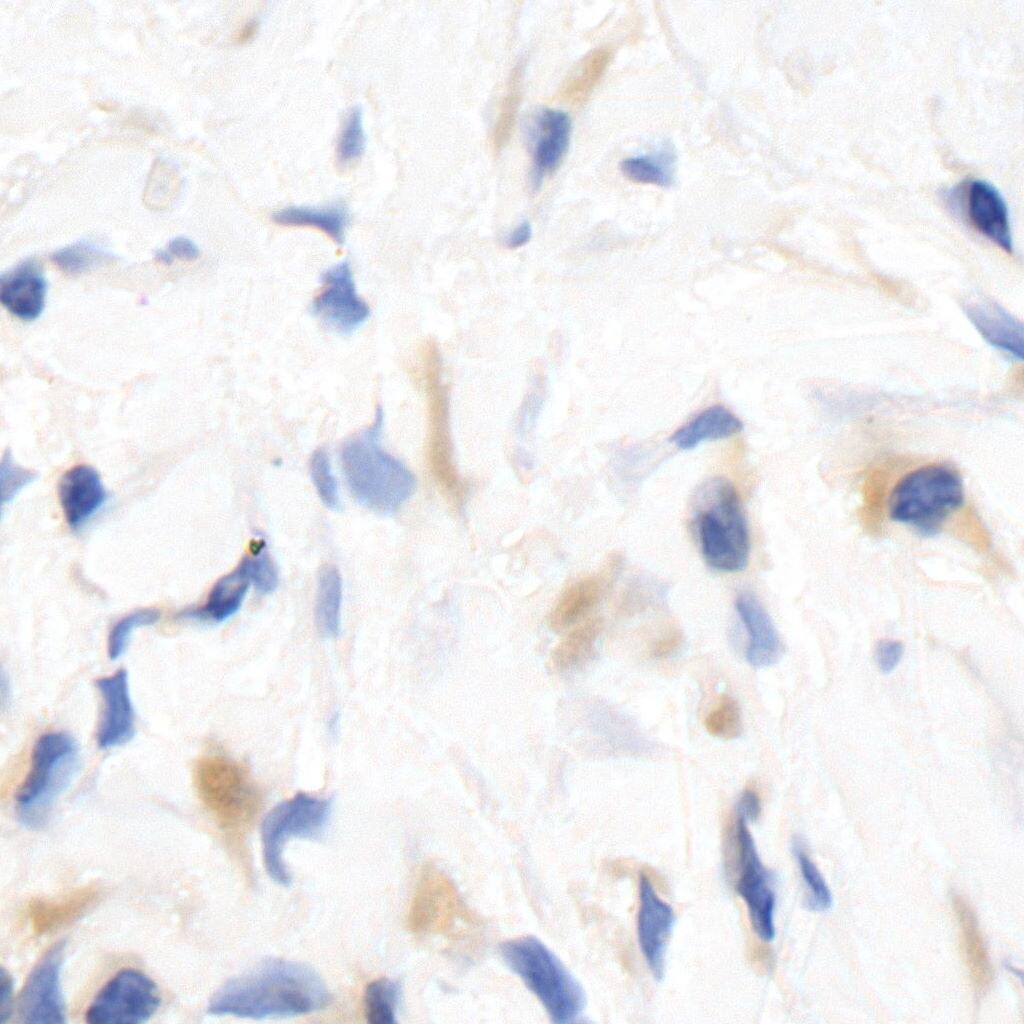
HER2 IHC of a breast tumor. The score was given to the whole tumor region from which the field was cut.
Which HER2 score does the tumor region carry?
The region is negative for HER2 by immunohistochemistry (score 0).